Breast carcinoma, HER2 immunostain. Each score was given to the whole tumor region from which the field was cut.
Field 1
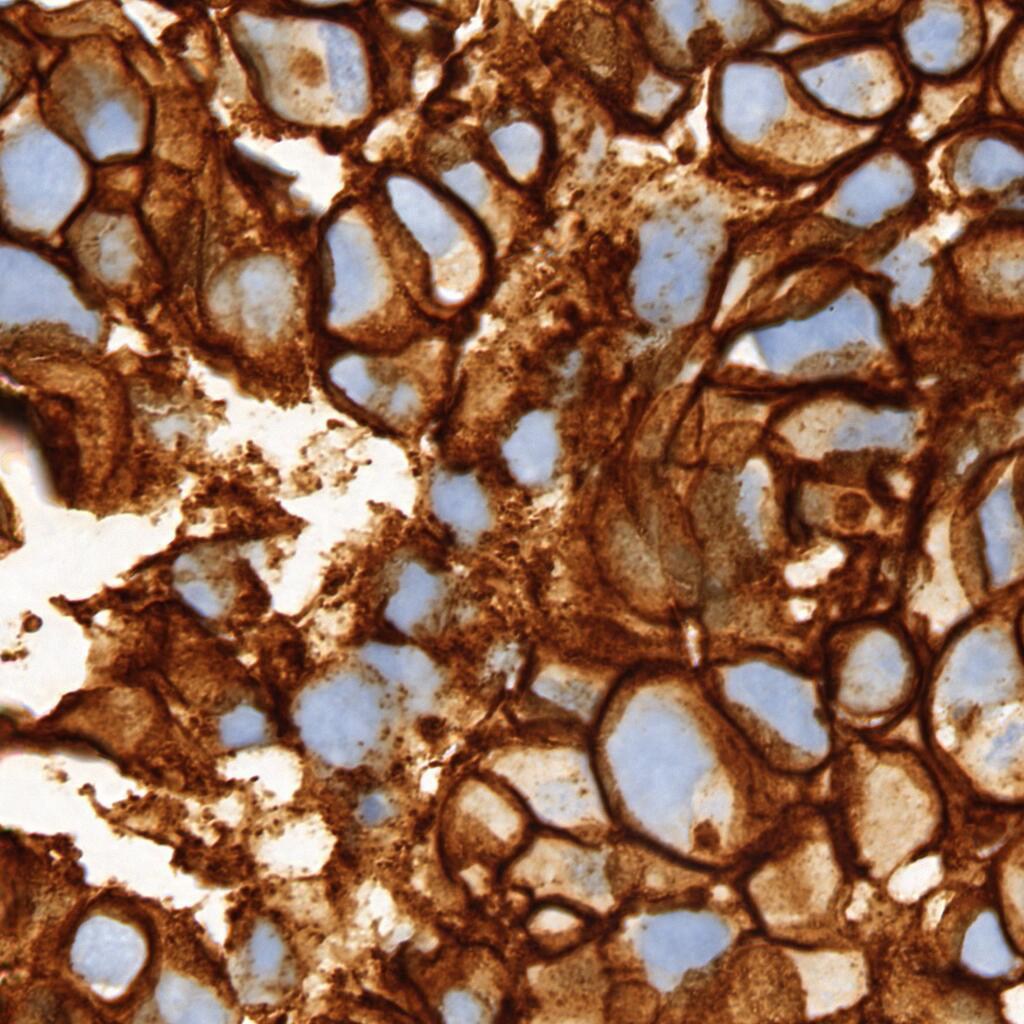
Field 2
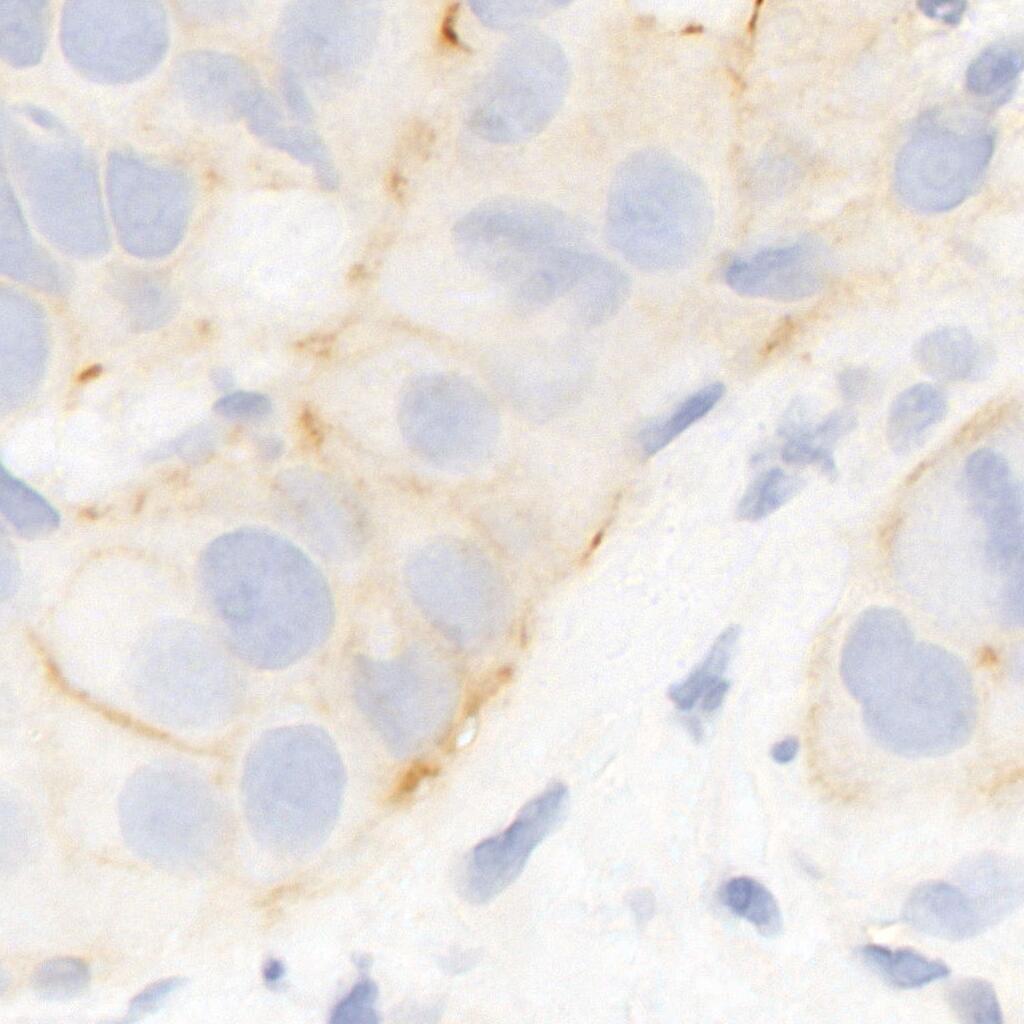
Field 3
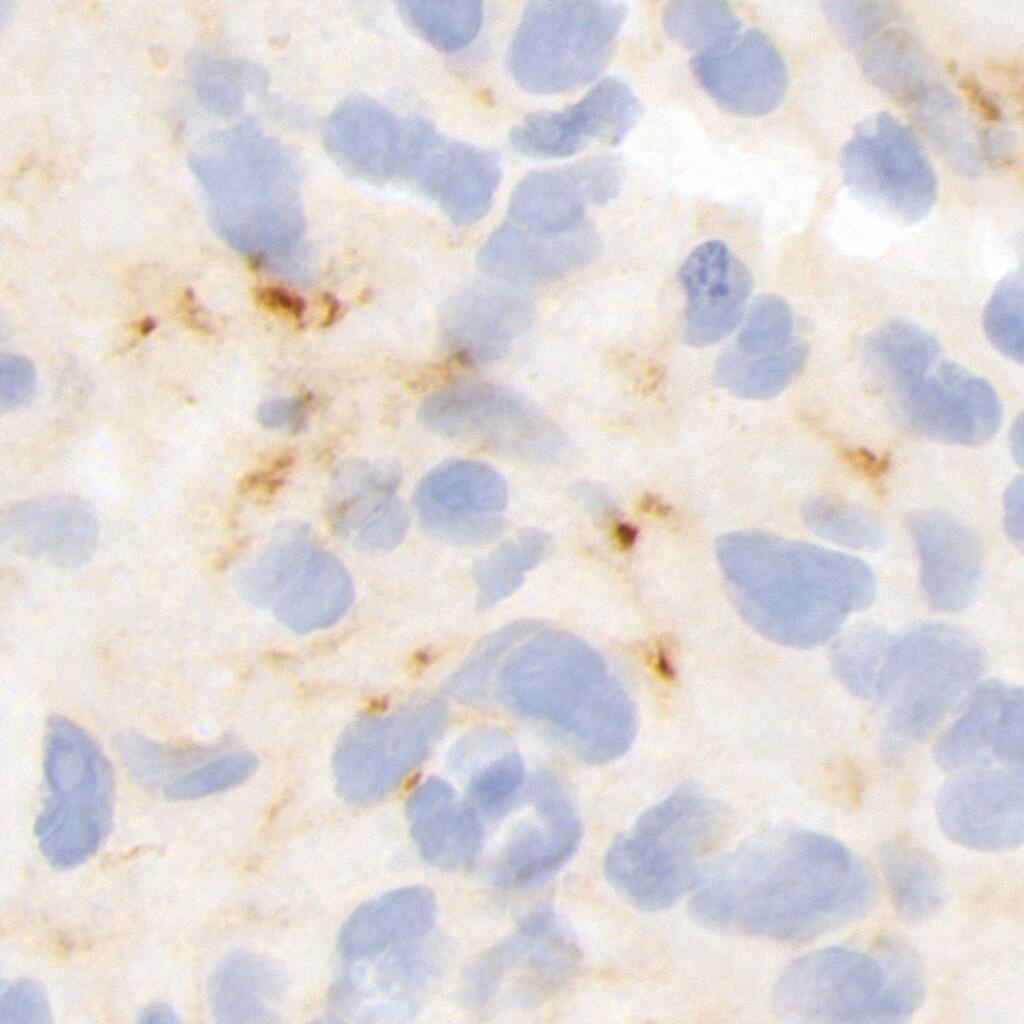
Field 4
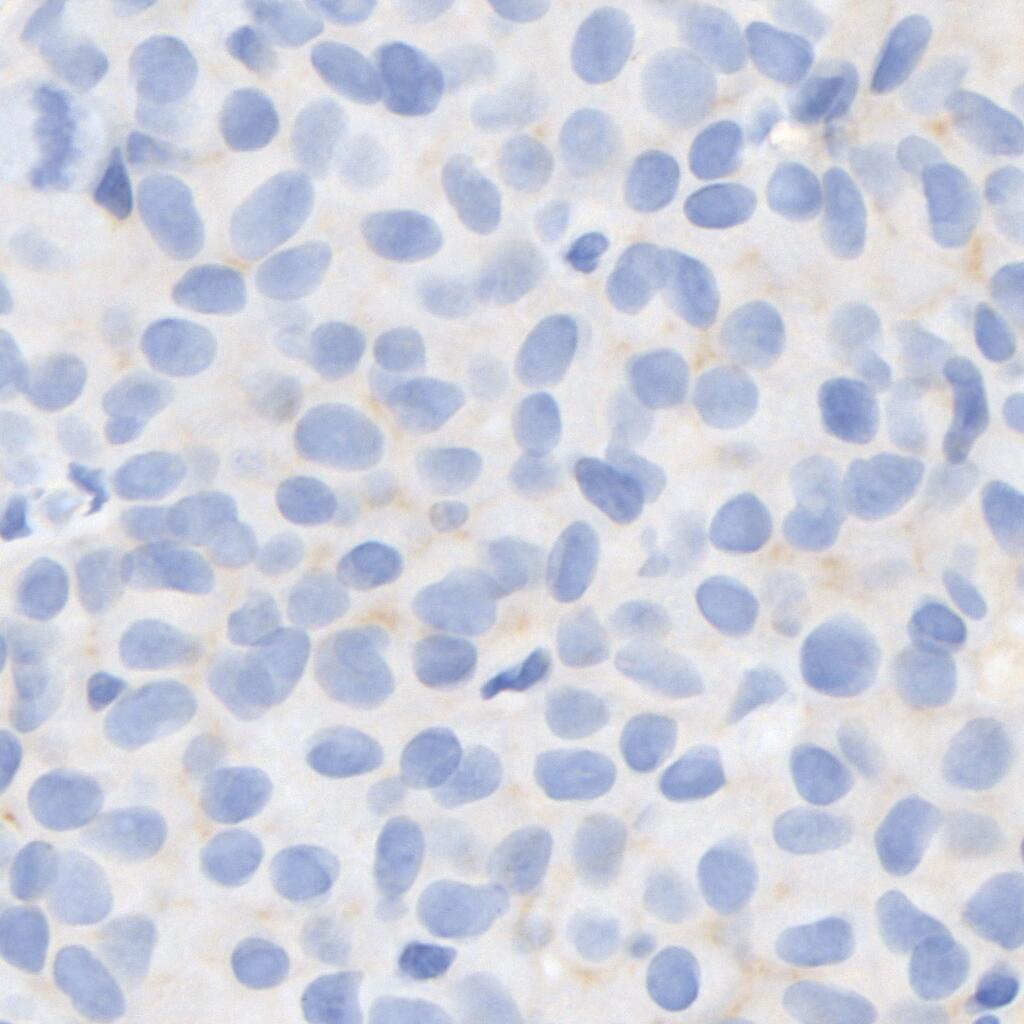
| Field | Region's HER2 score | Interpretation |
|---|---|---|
| 1 | 3+ | positive |
| 2 | 1+ | negative |
| 3 | 1+ | negative |
| 4 | 0 | negative |